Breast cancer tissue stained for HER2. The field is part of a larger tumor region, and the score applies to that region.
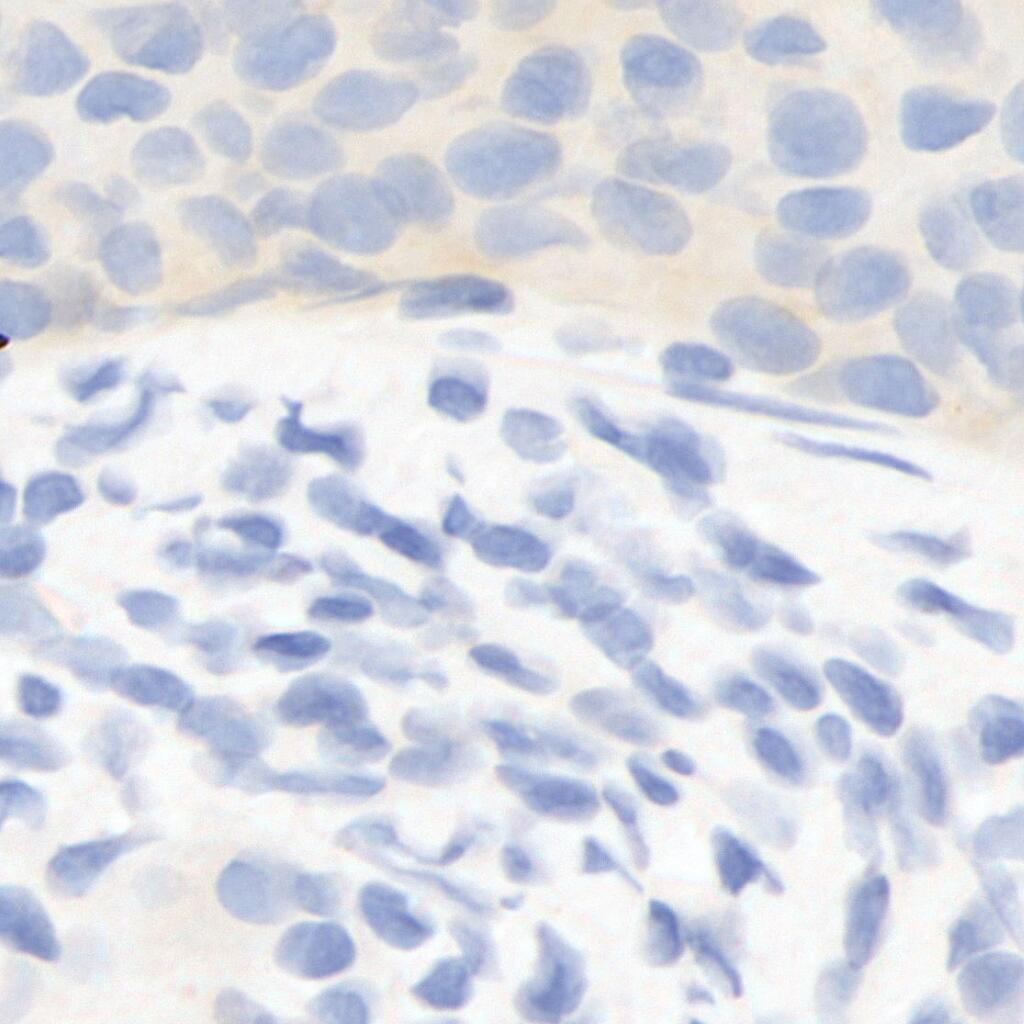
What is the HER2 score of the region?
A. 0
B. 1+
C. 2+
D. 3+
A. 0